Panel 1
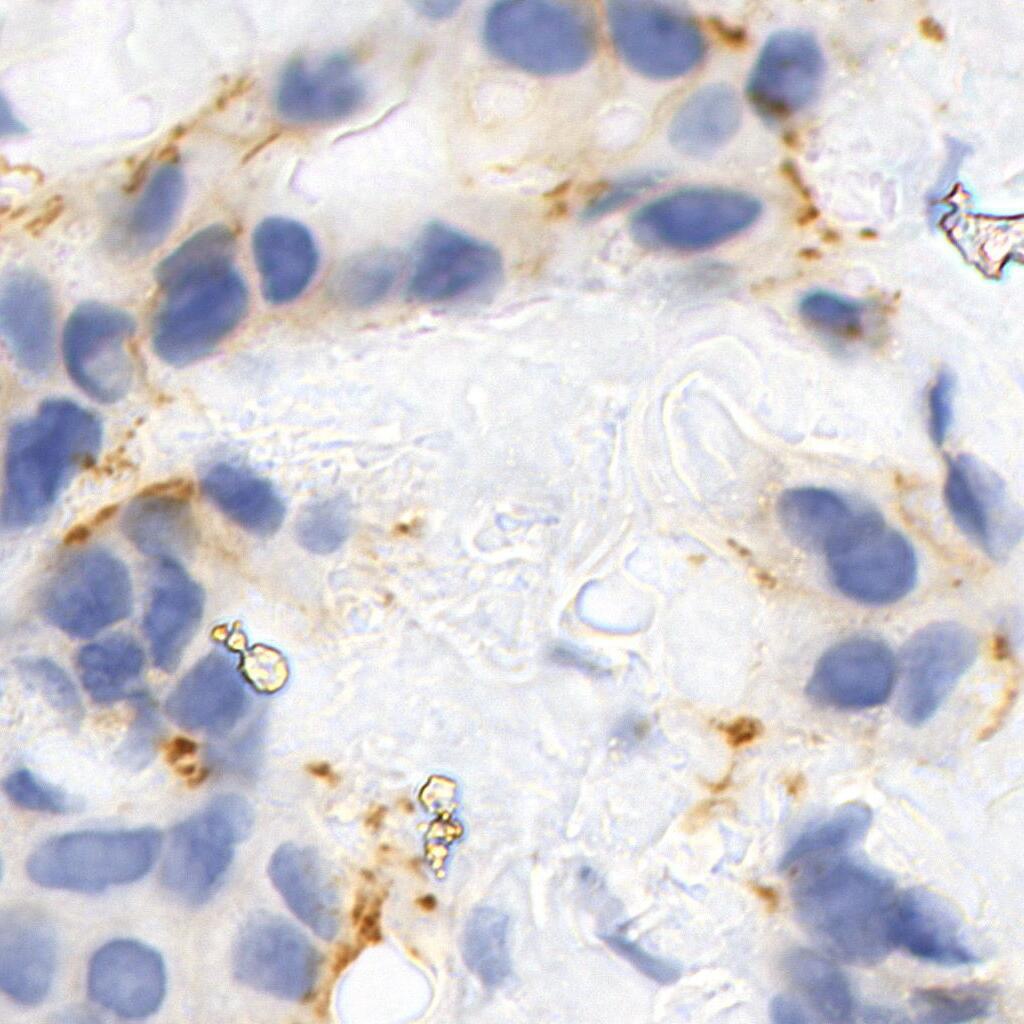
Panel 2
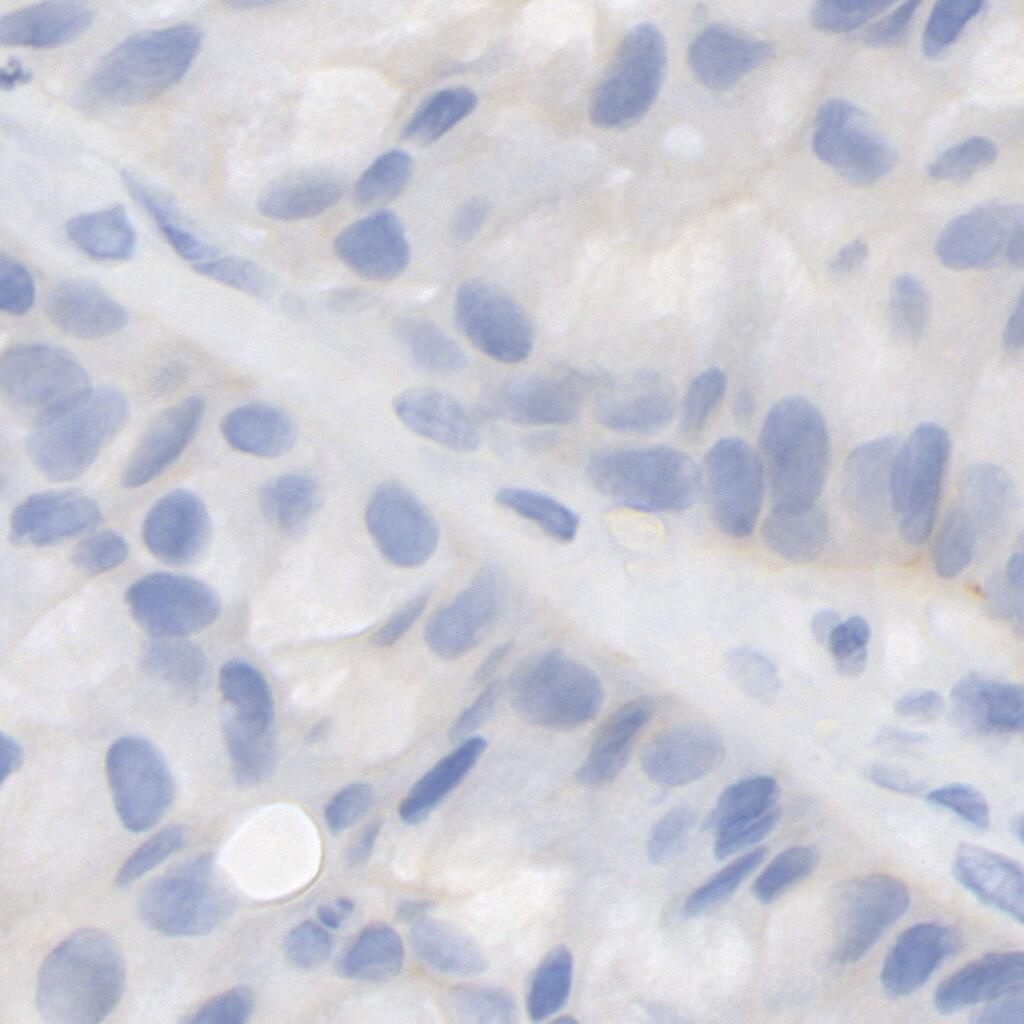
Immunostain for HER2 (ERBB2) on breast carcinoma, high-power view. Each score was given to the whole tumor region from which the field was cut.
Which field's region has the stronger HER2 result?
The region of Panel 1 (1+) scores higher than the region of Panel 2 (0).
Panel 1: negative.
Panel 2: negative.